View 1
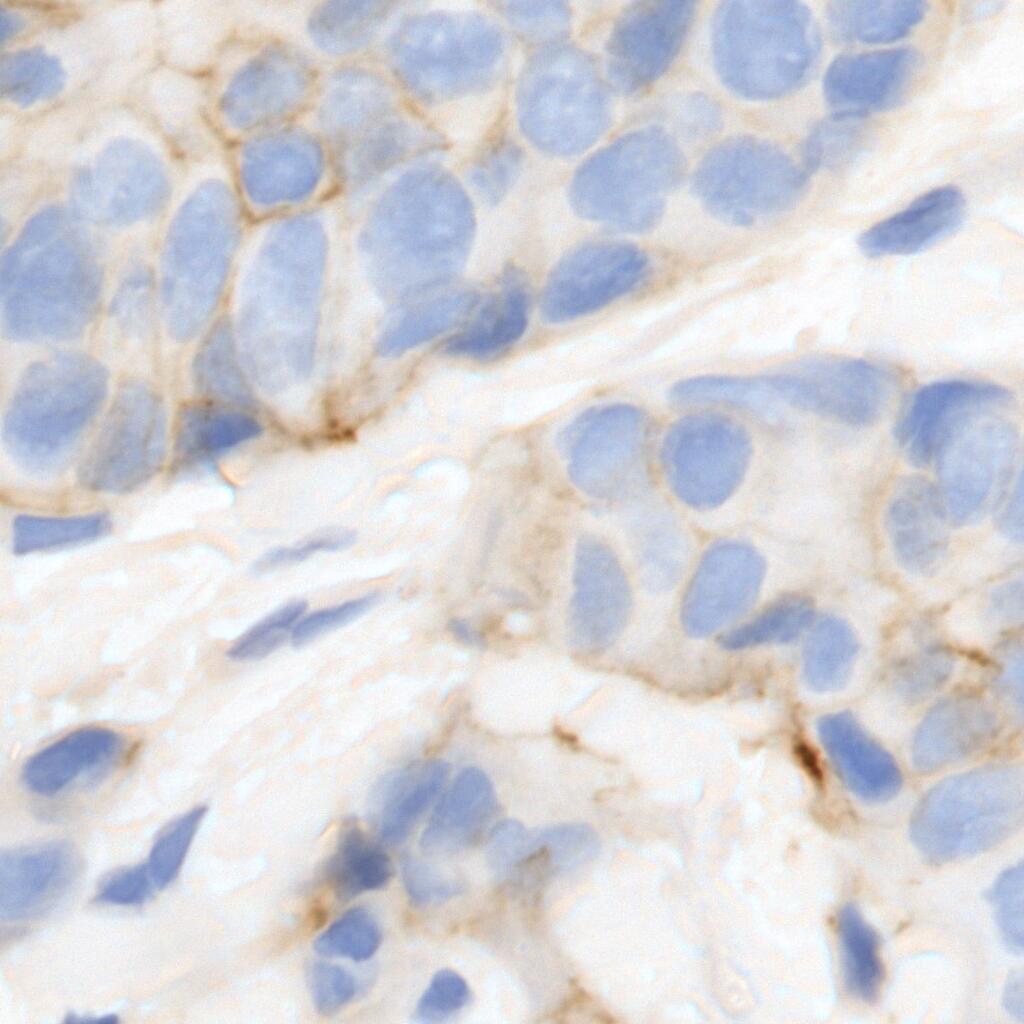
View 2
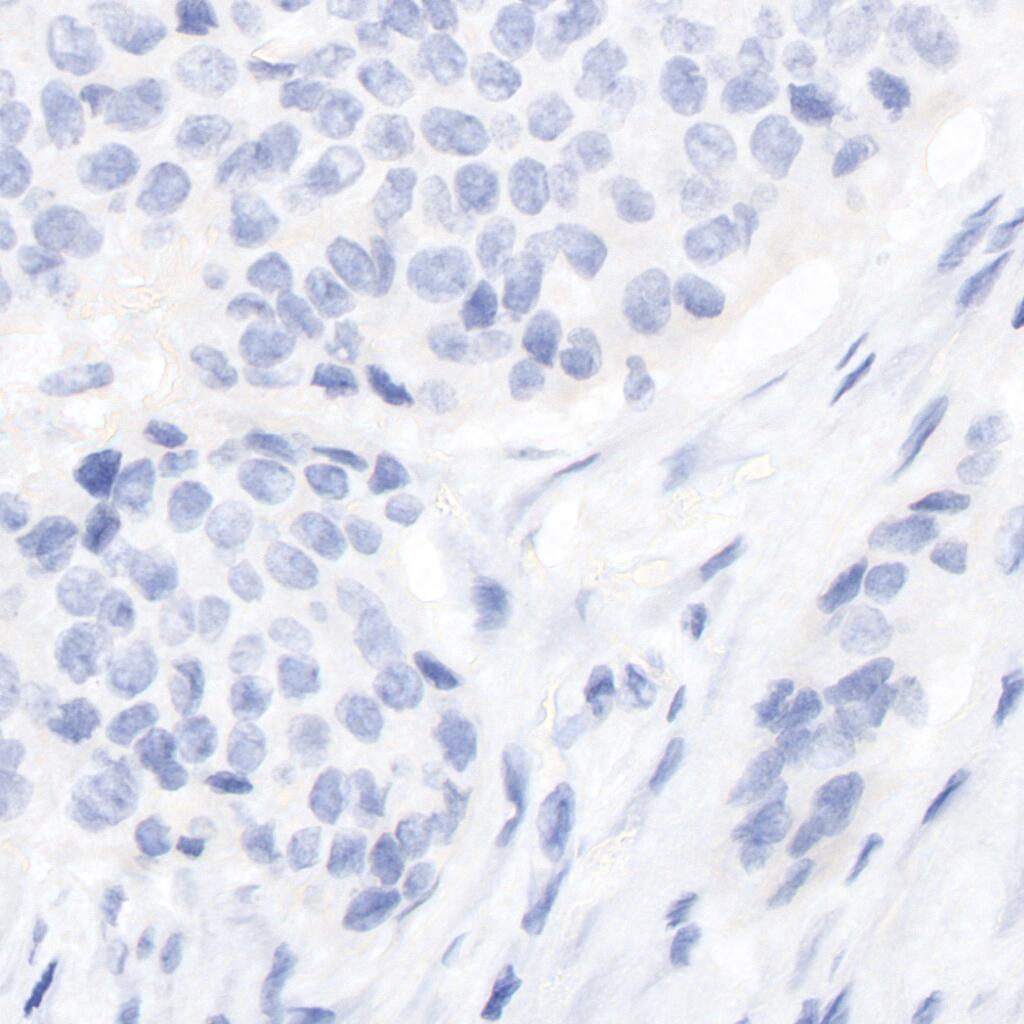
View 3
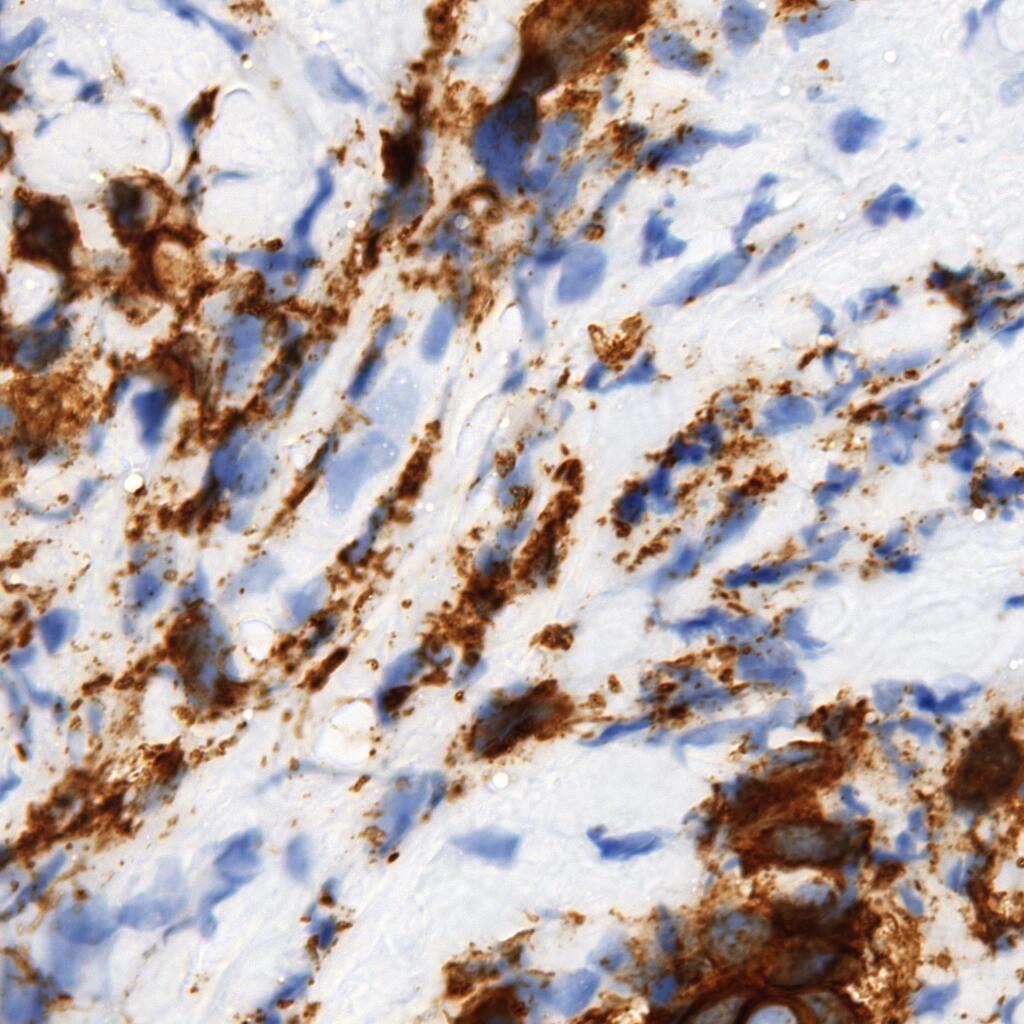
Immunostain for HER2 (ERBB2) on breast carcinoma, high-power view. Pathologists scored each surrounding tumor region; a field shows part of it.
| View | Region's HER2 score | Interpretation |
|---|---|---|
| 1 | 1+ | negative |
| 2 | 0 | negative |
| 3 | 3+ | positive |